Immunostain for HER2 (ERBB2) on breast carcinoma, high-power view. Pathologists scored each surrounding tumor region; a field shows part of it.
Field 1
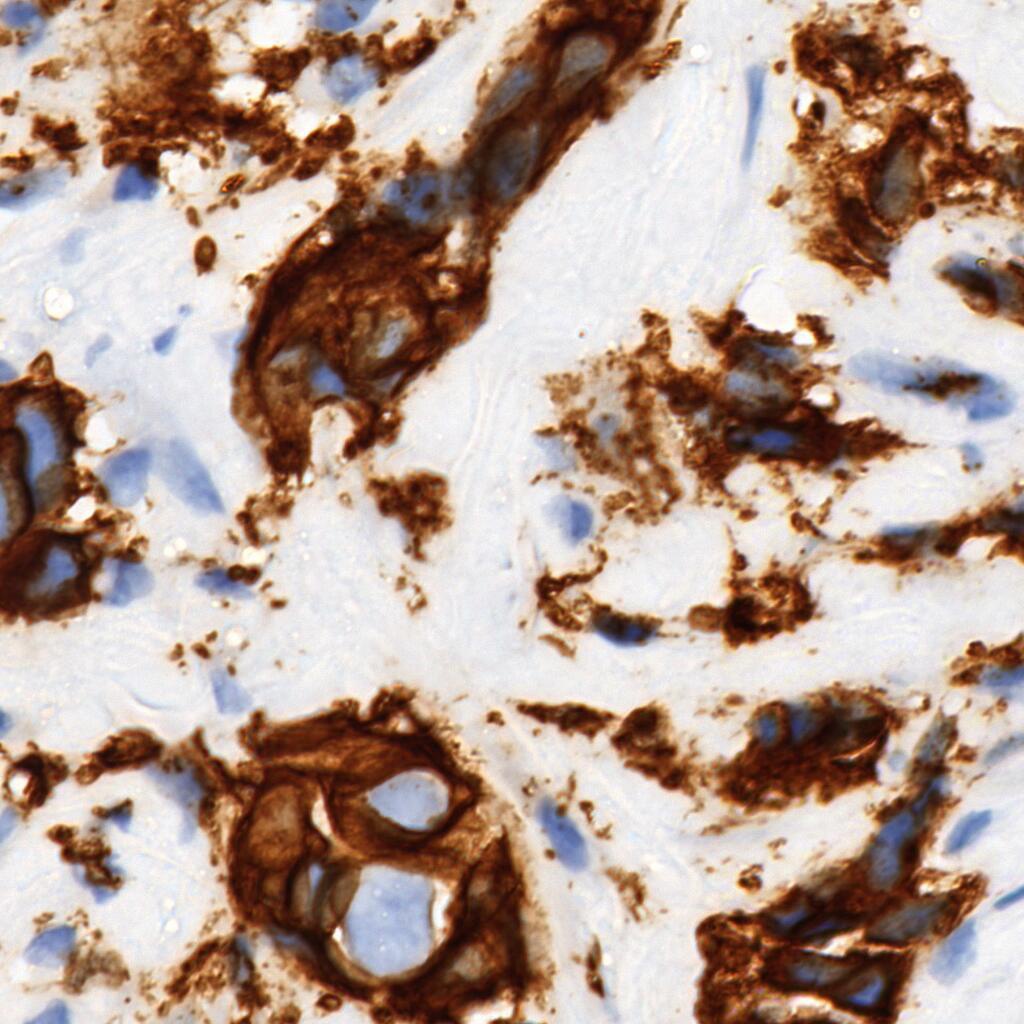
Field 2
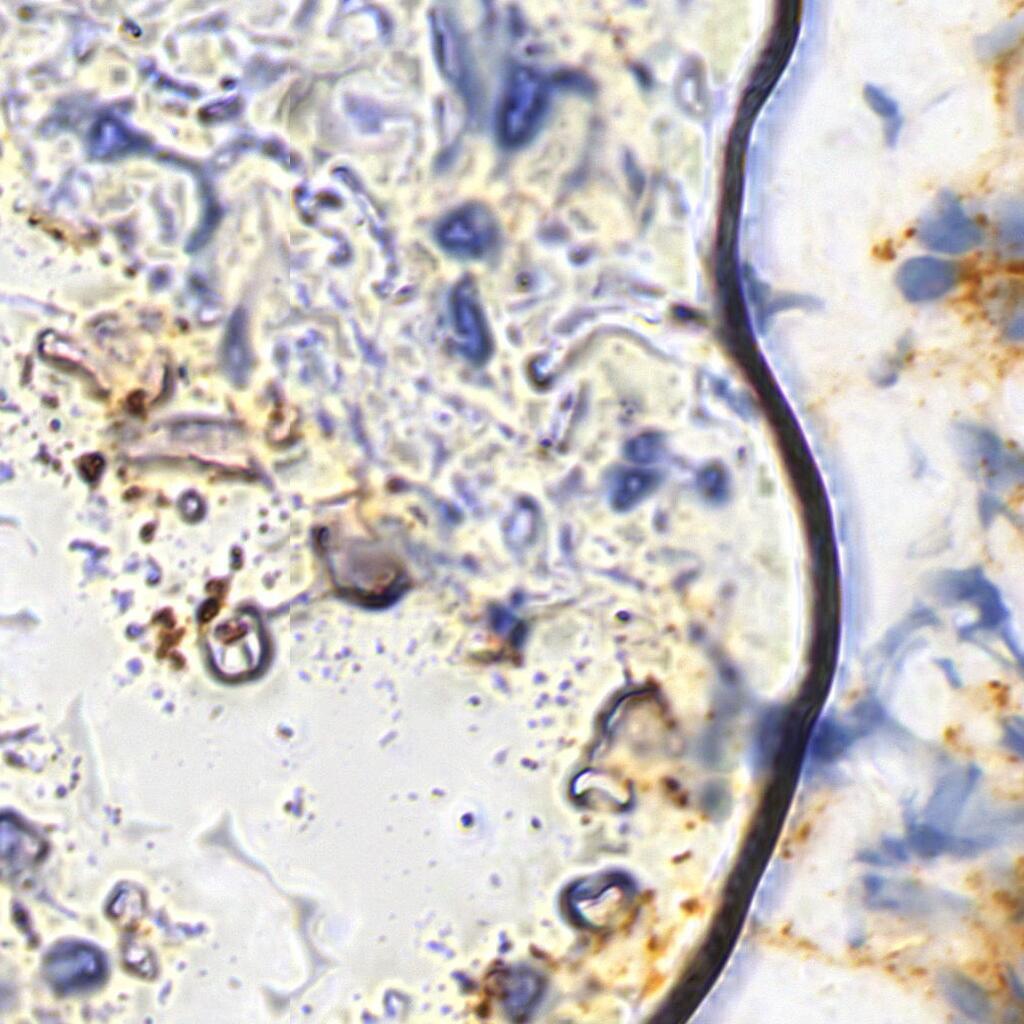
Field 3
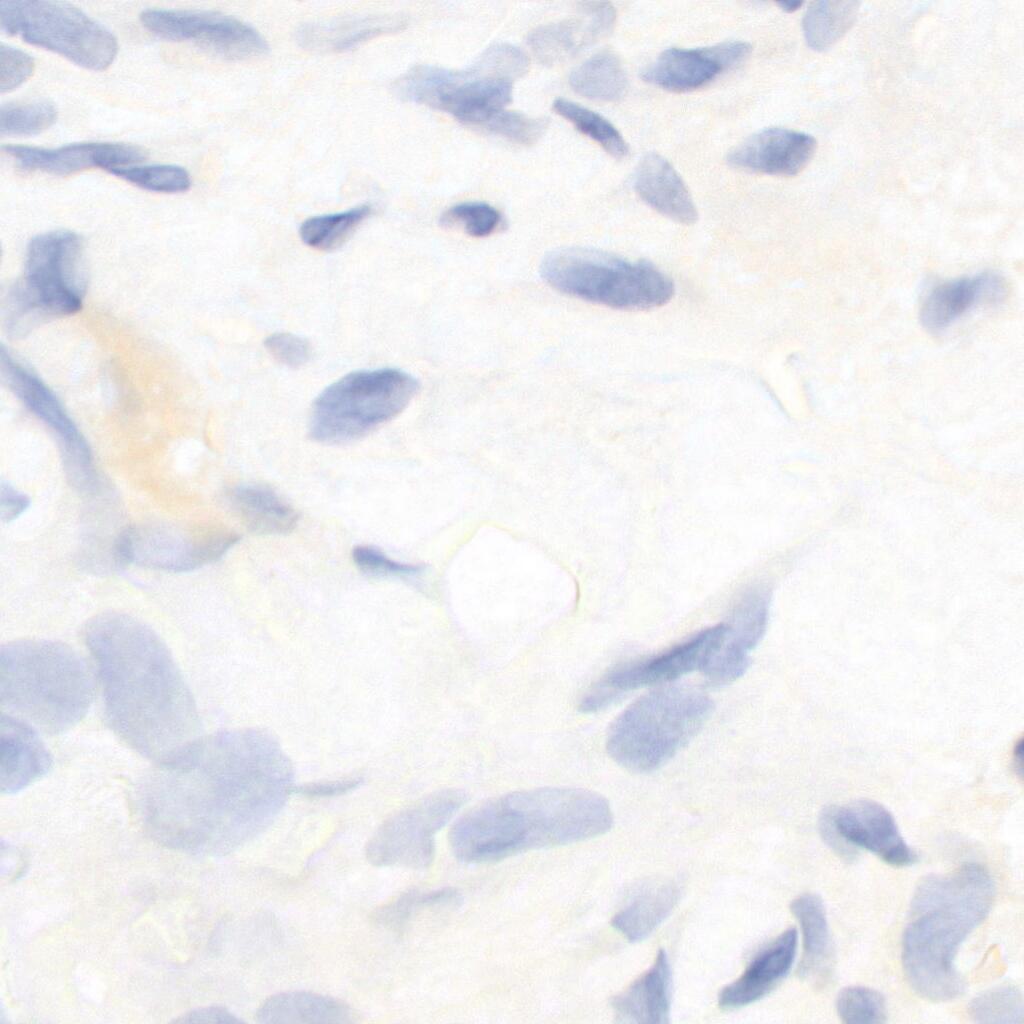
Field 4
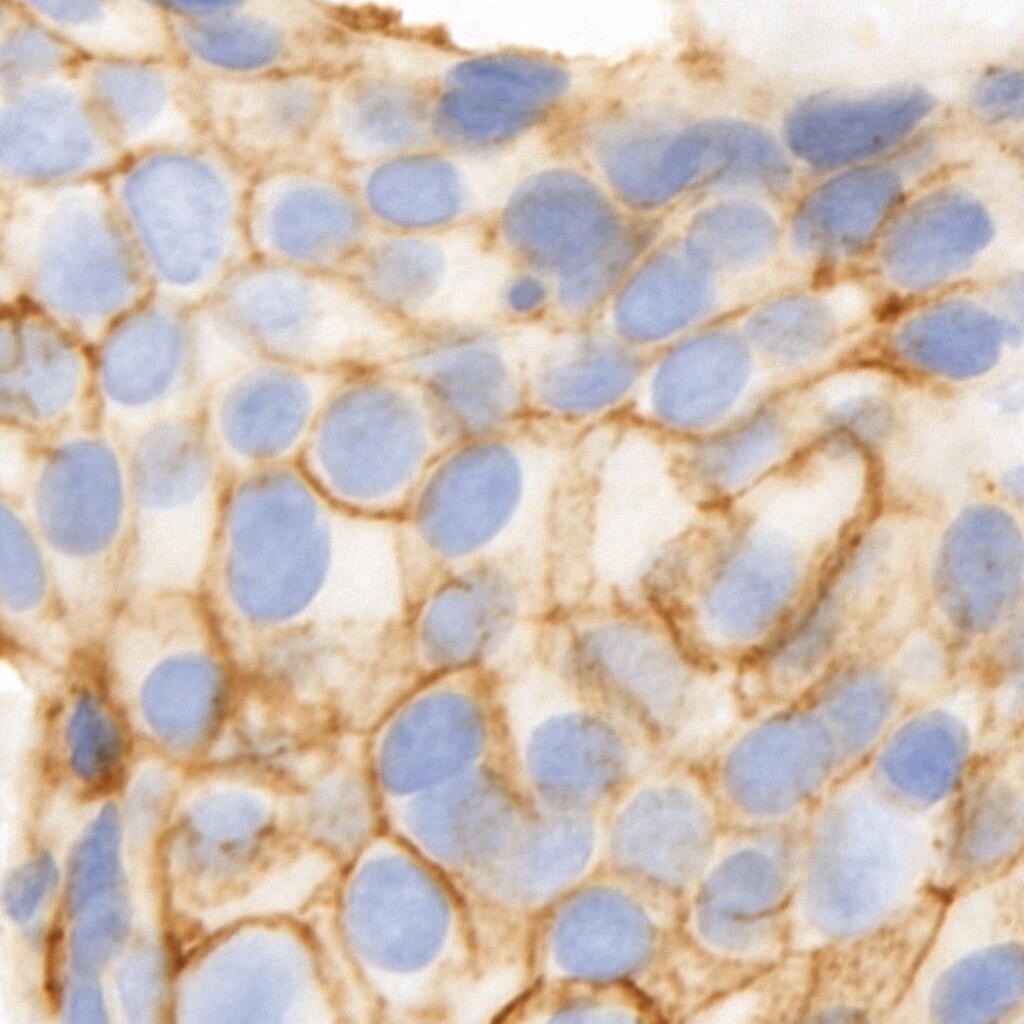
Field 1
HER2 score of the region: 3+, positive. This score means strong, complete circumferential membrane staining in more than 10% of tumor cells.
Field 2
HER2 score of the region: 1+ (negative).
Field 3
The region is negative for HER2 by immunohistochemistry (score 0).
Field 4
The region is equivocal for HER2 by immunohistochemistry (score 2+).